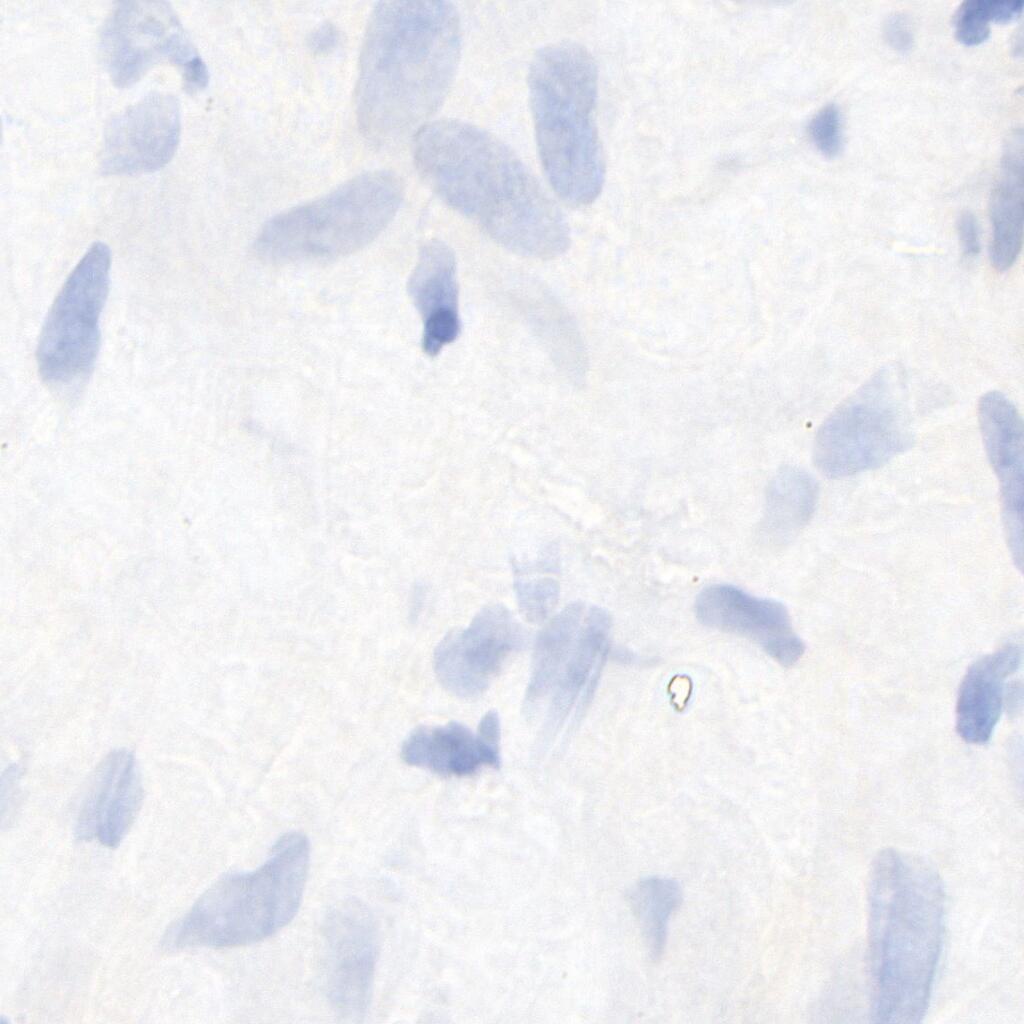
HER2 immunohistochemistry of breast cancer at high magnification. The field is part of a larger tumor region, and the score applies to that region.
IHC score of the tumor region: 0
Interpretation: negative